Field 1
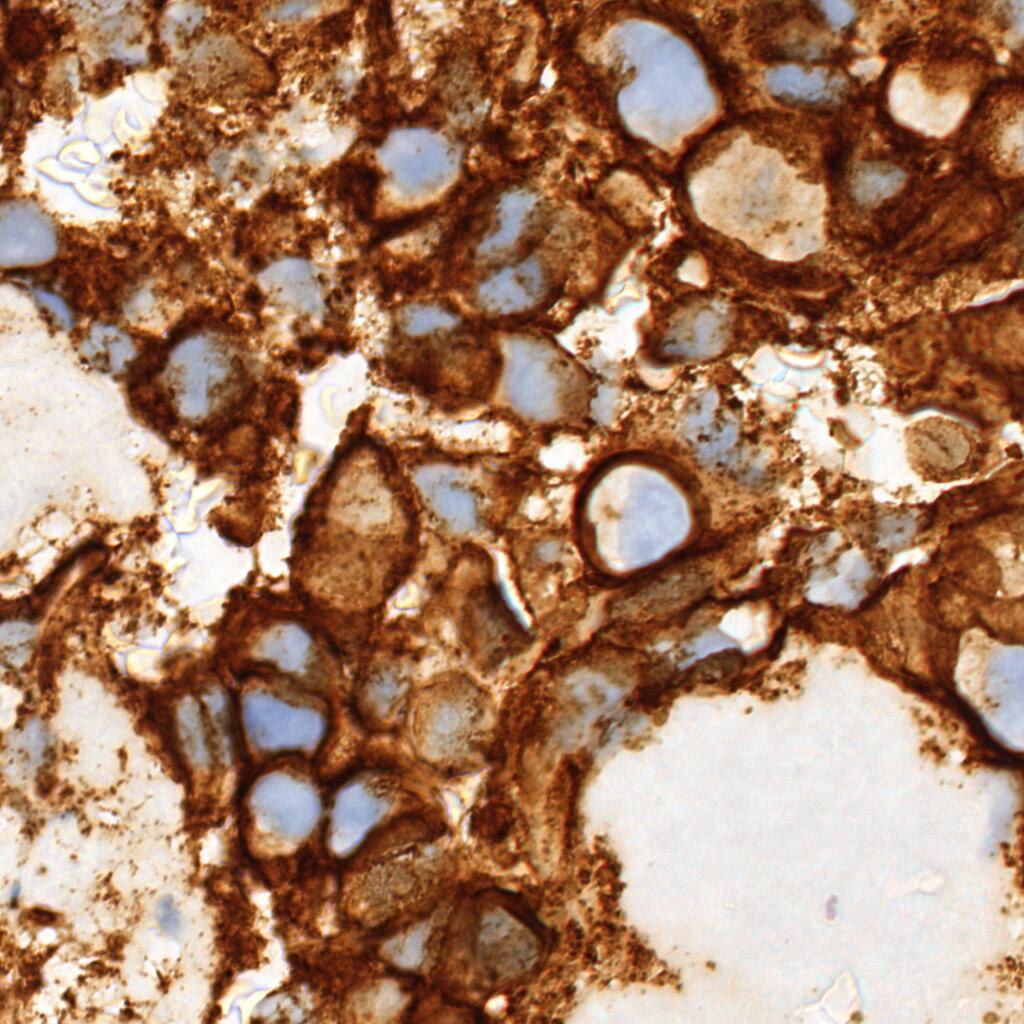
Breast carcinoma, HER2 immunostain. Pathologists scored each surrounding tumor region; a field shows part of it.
{"region_her2_score": "3+", "interpretation": "positive"}
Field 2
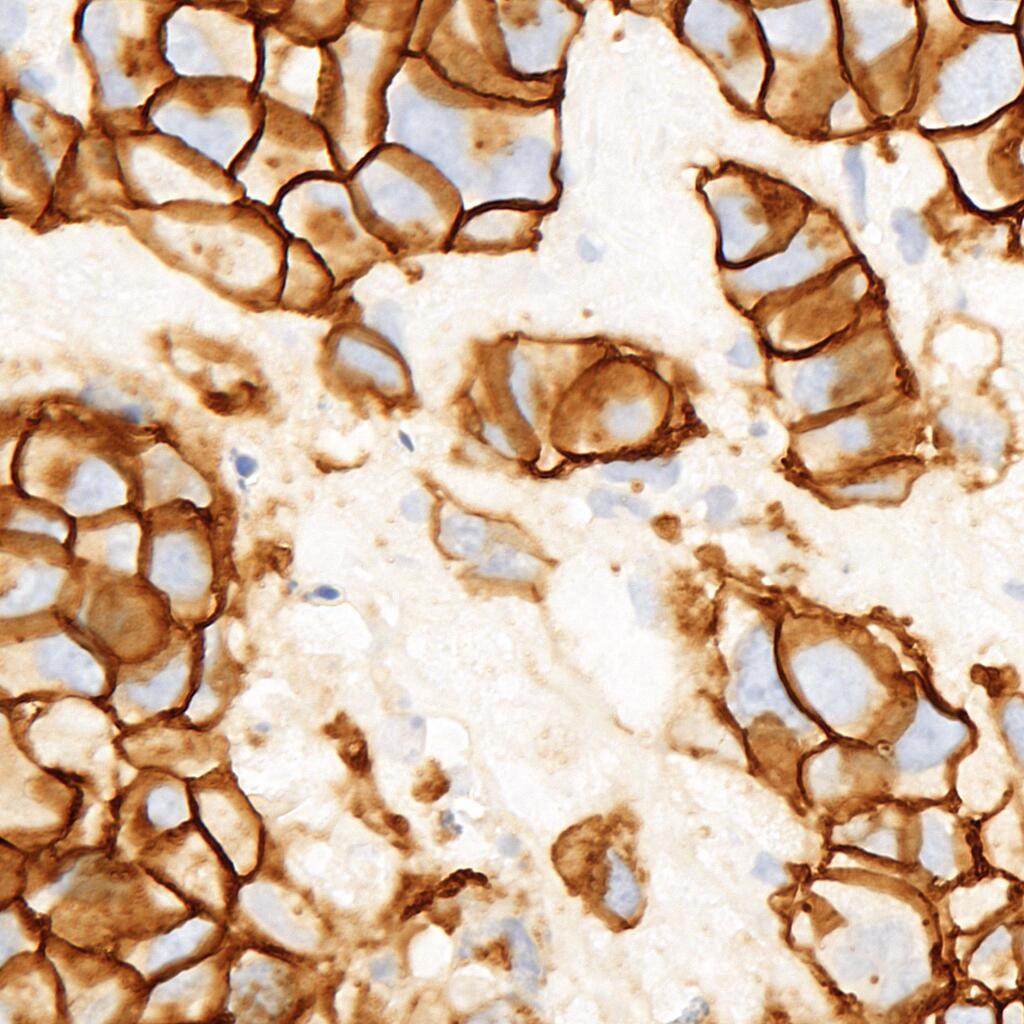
{"region_her2_ihc_score": "3+", "interpretation": "positive"}